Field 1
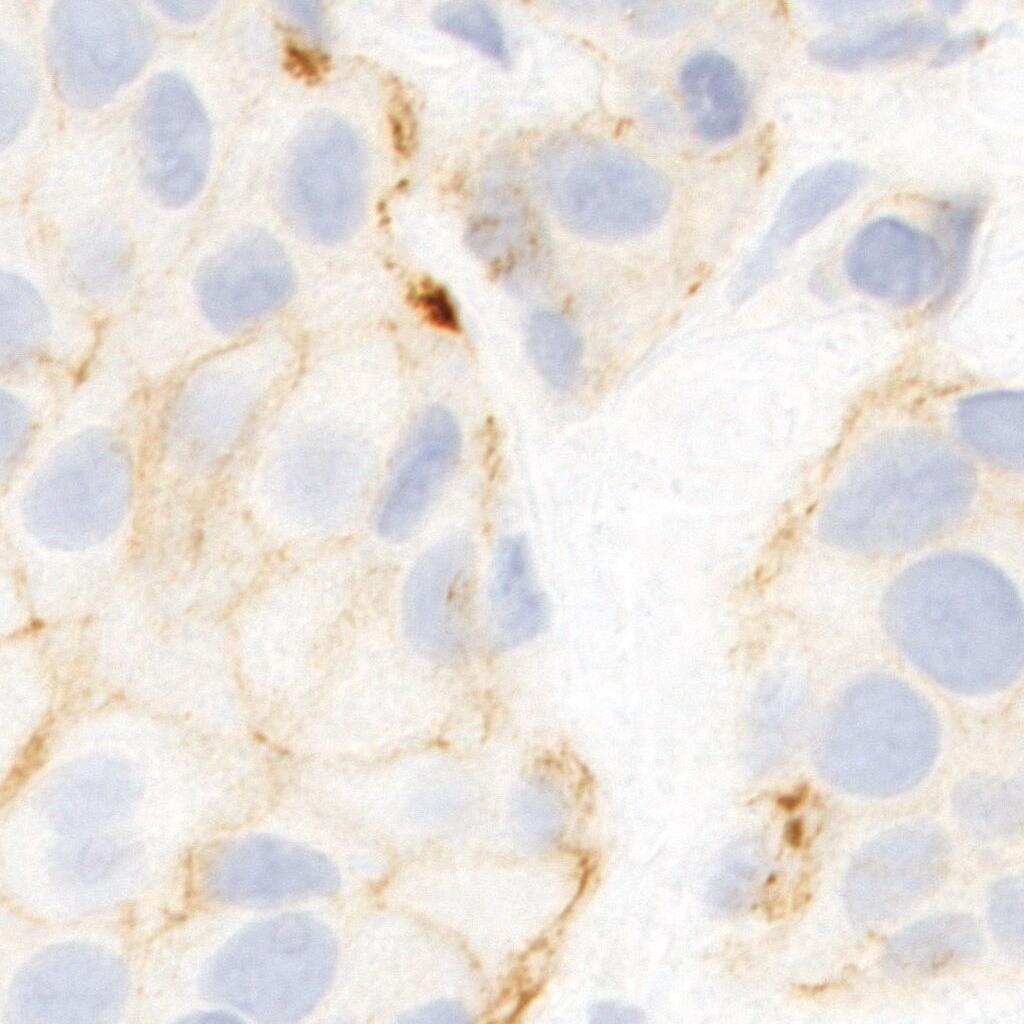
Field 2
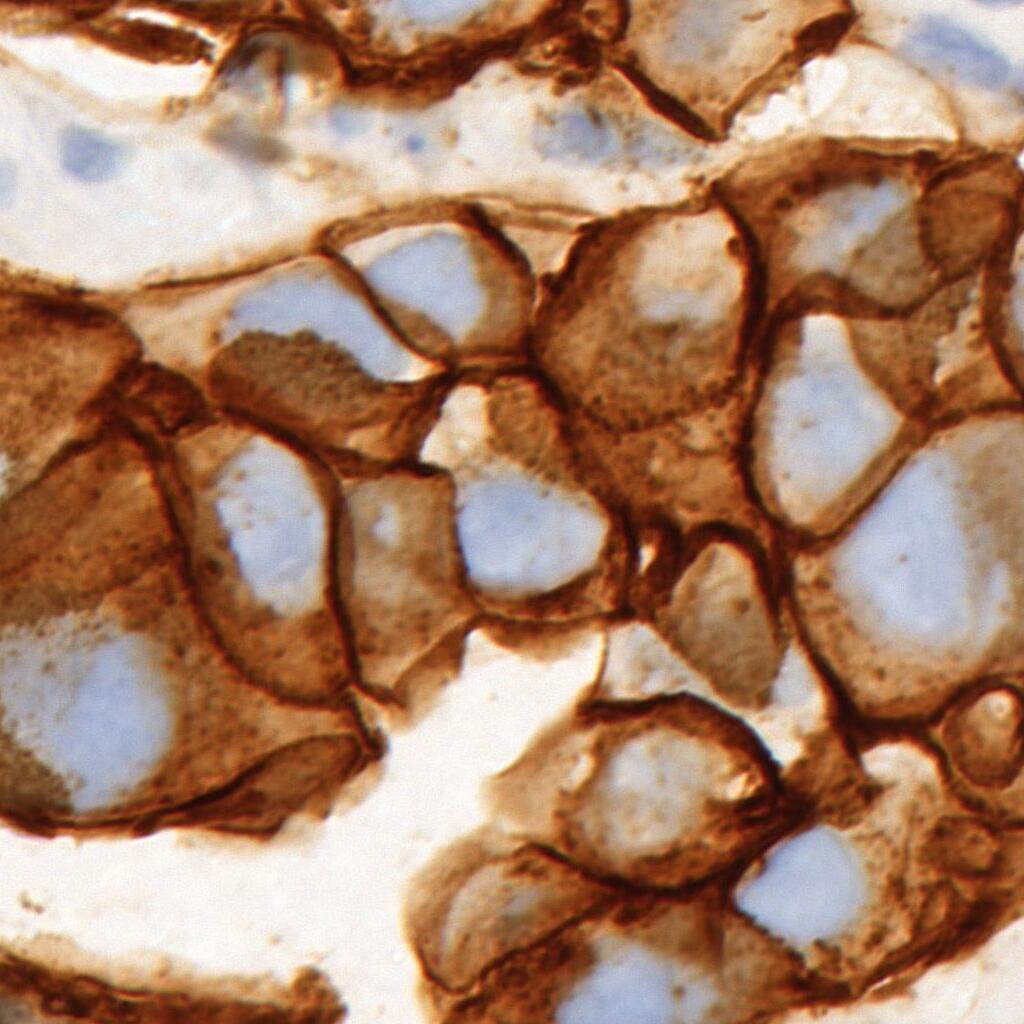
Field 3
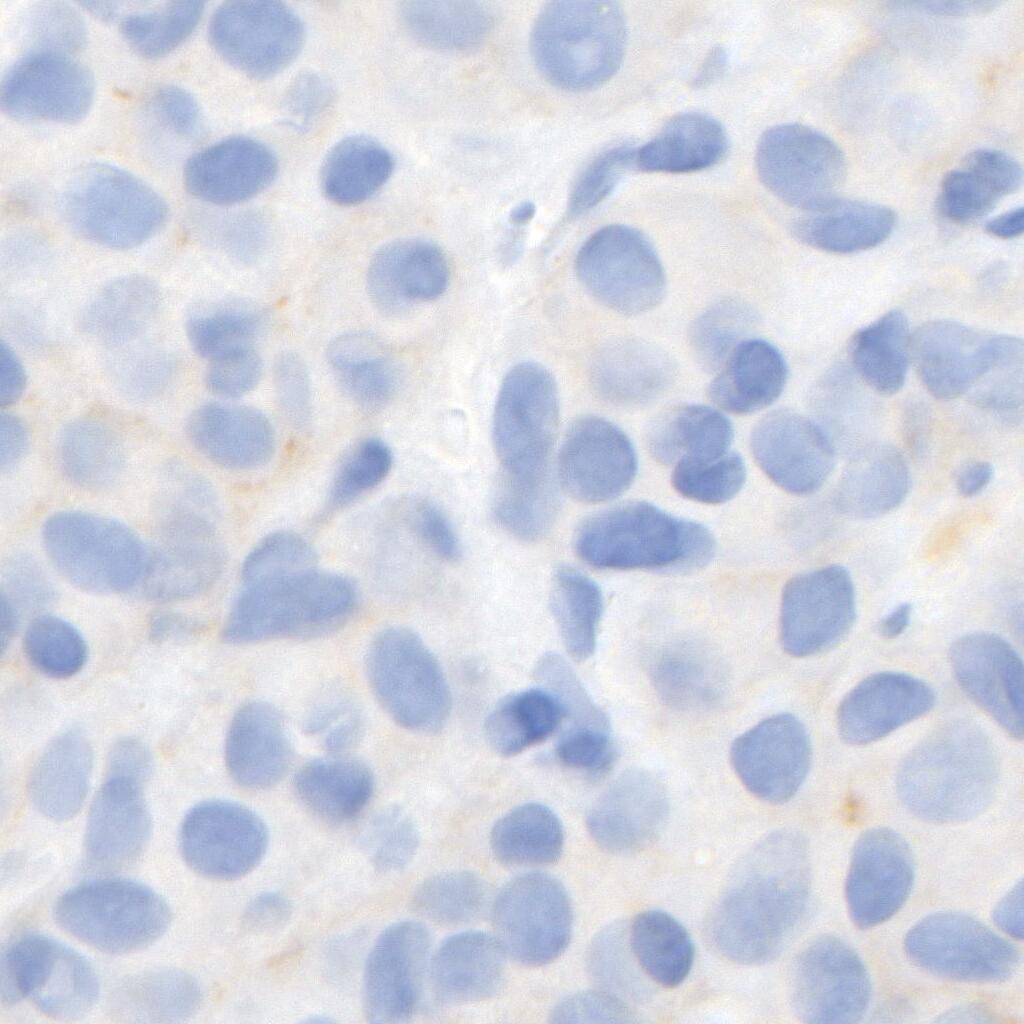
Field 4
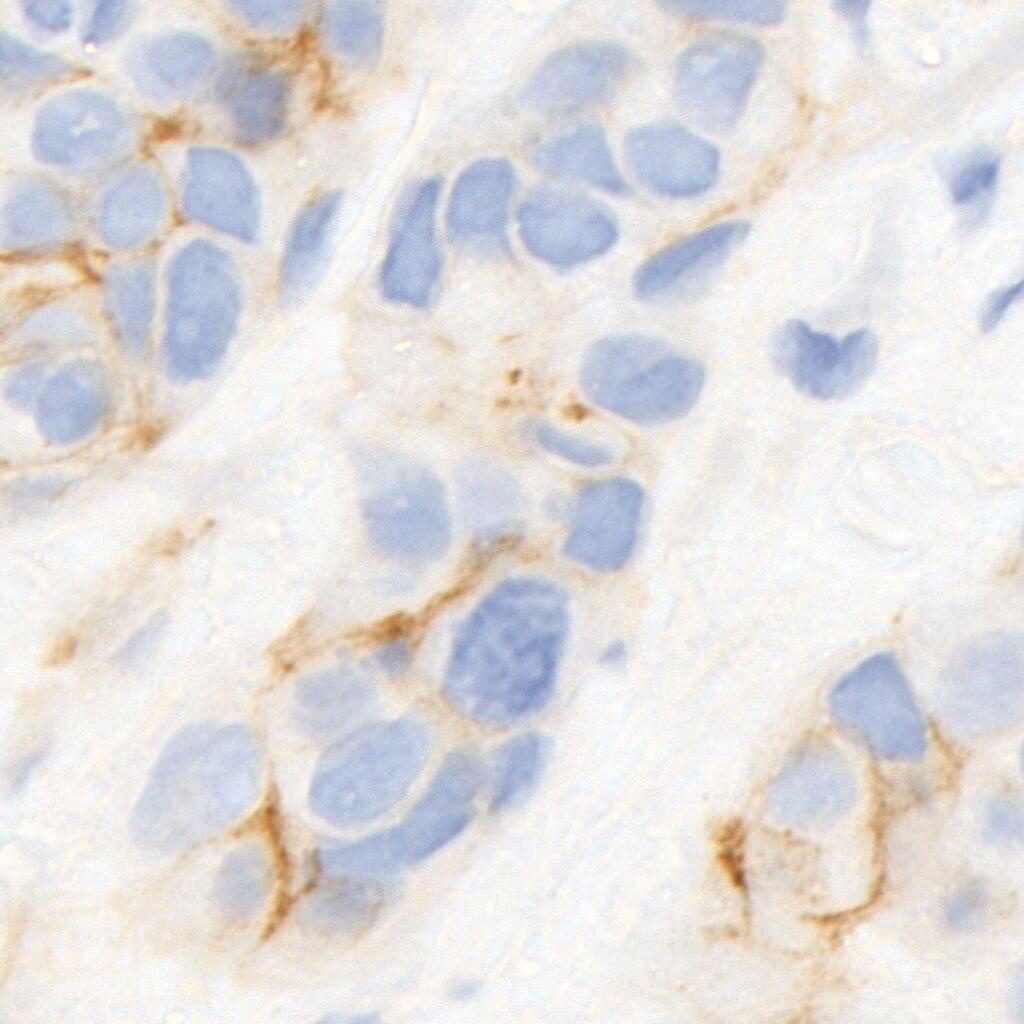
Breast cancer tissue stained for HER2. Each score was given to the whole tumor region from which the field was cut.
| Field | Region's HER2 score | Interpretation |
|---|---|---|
| 1 | 1+ | negative |
| 2 | 3+ | positive |
| 3 | 0 | negative |
| 4 | 1+ | negative |